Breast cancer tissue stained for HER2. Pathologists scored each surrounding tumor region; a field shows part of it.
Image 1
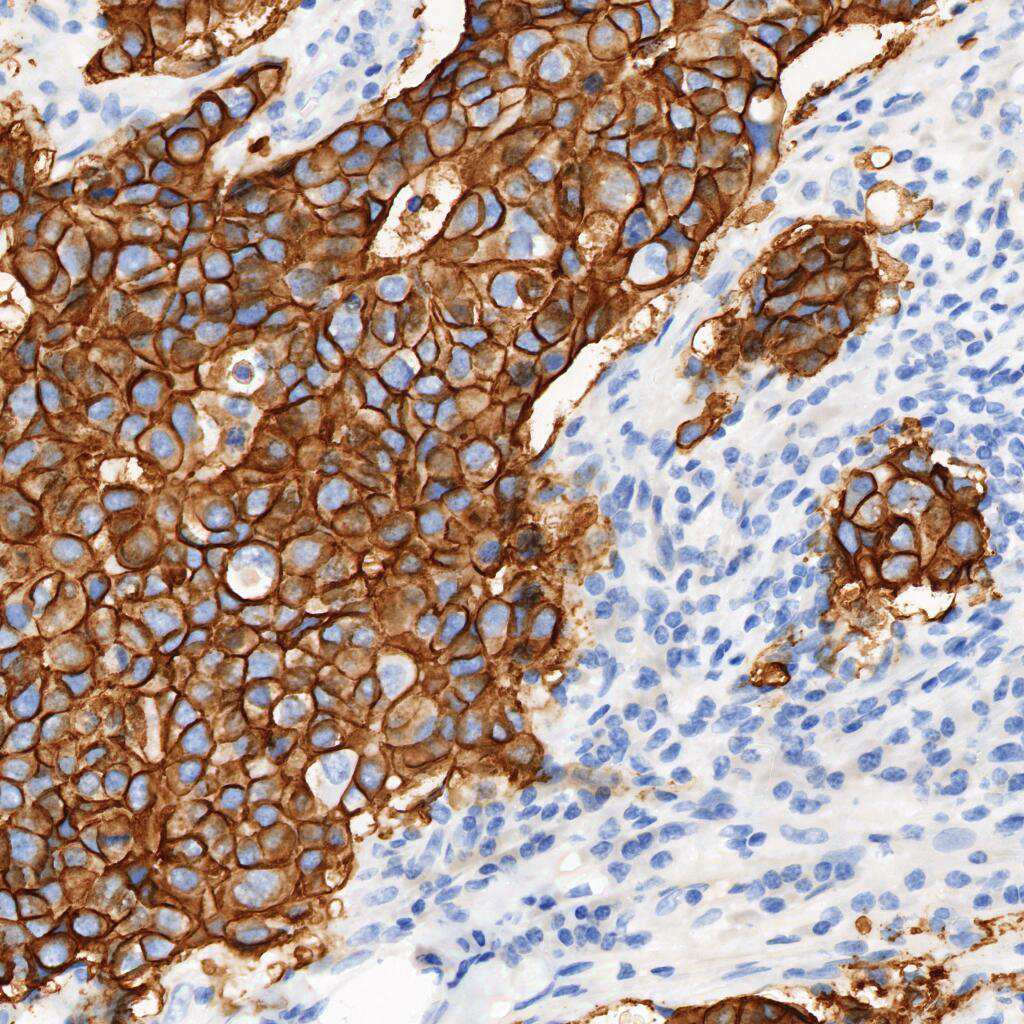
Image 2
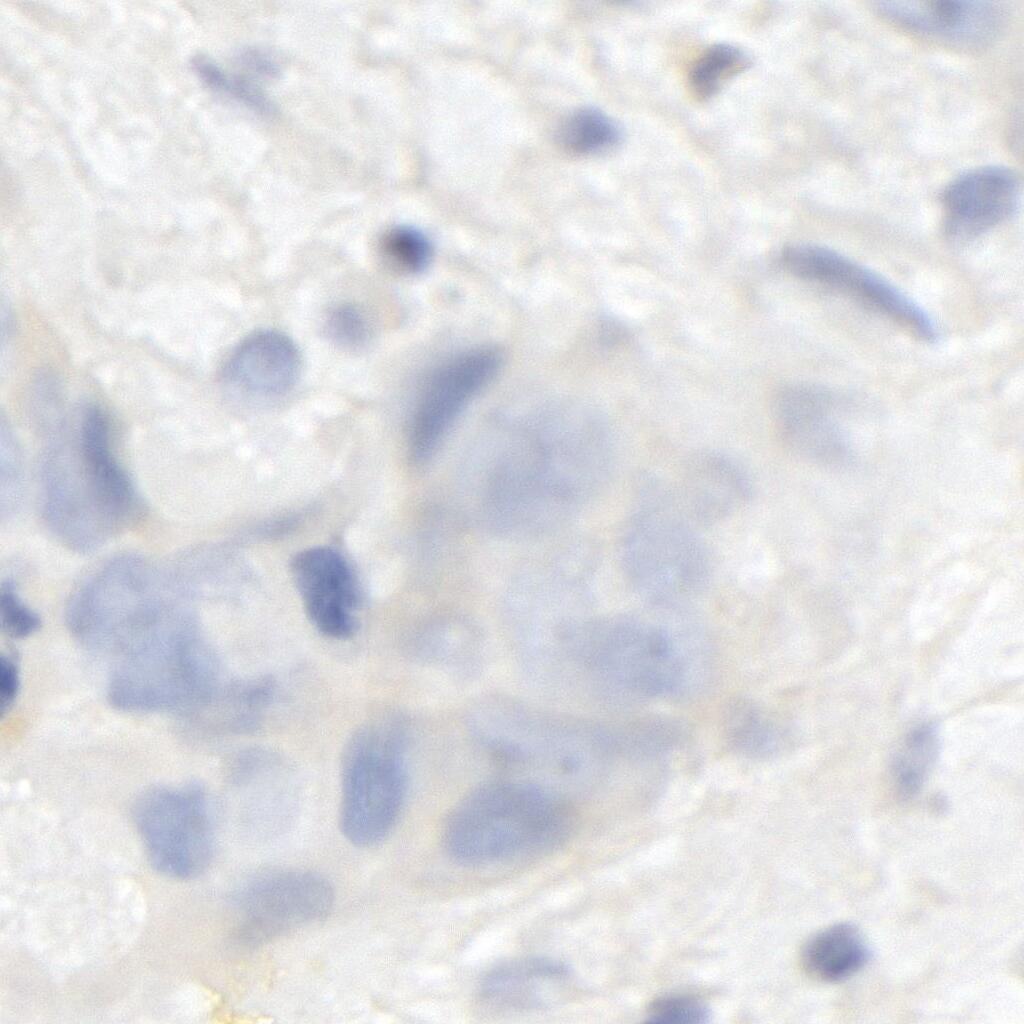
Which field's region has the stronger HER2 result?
The region of Image 1 (3+) scores higher than the region of Image 2 (1+).
Image 1: positive.
Image 2: negative.